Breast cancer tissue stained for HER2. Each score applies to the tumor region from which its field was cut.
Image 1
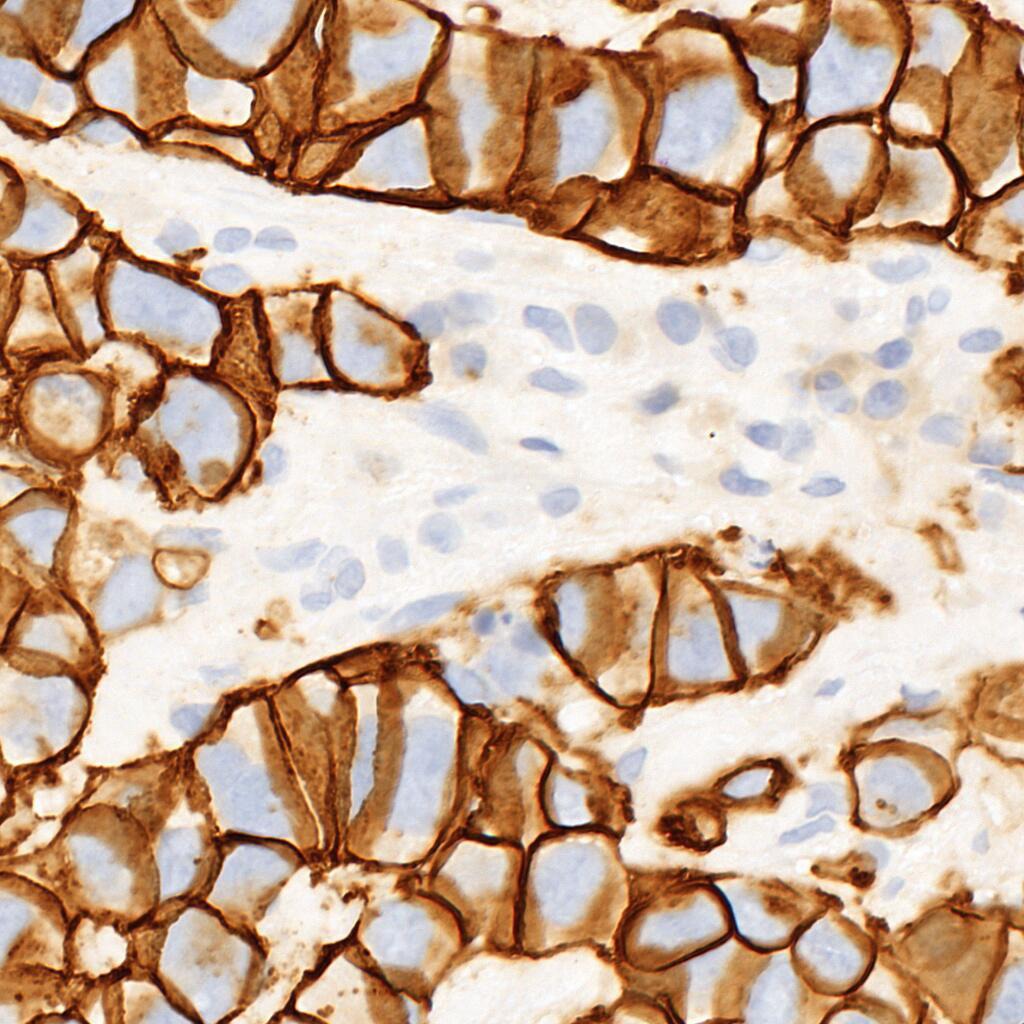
The region is positive for HER2 by immunohistochemistry (score 3+).
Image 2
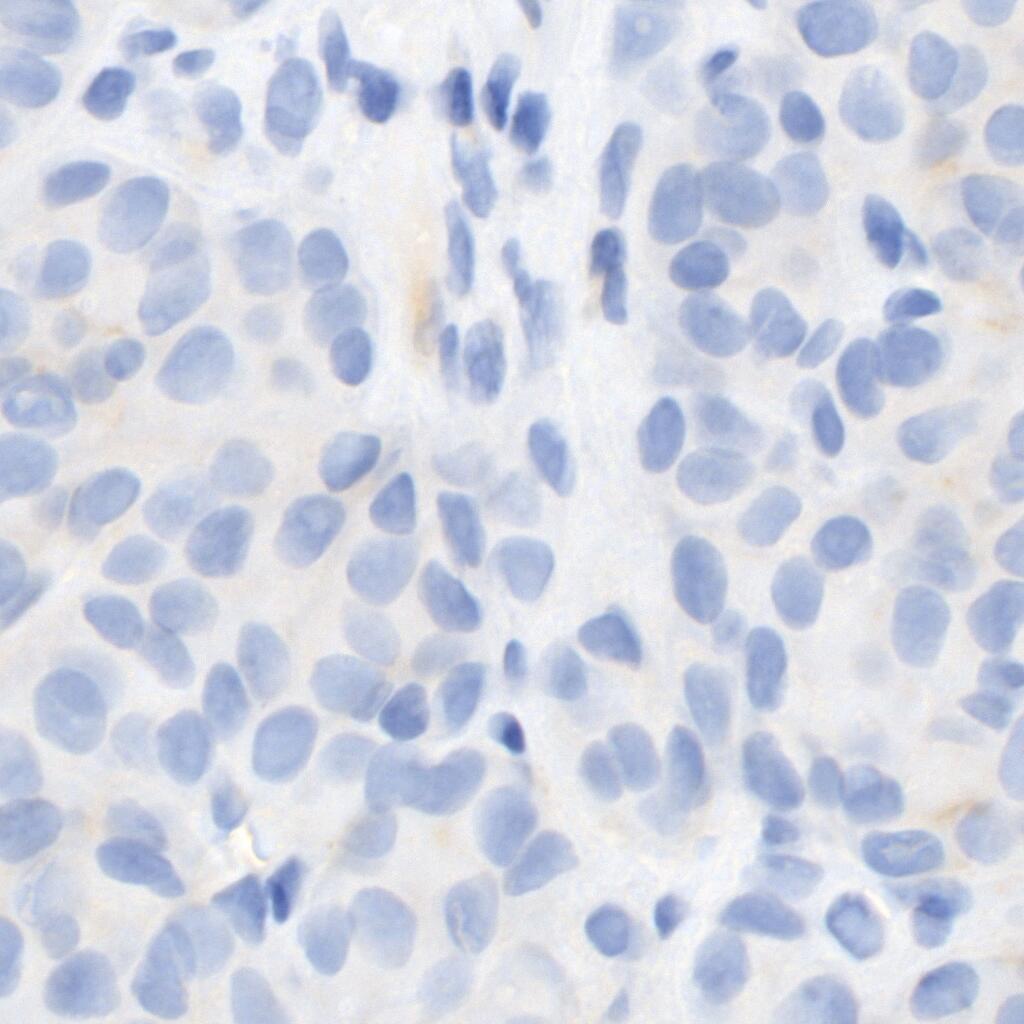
The region scores 0, which is negative.
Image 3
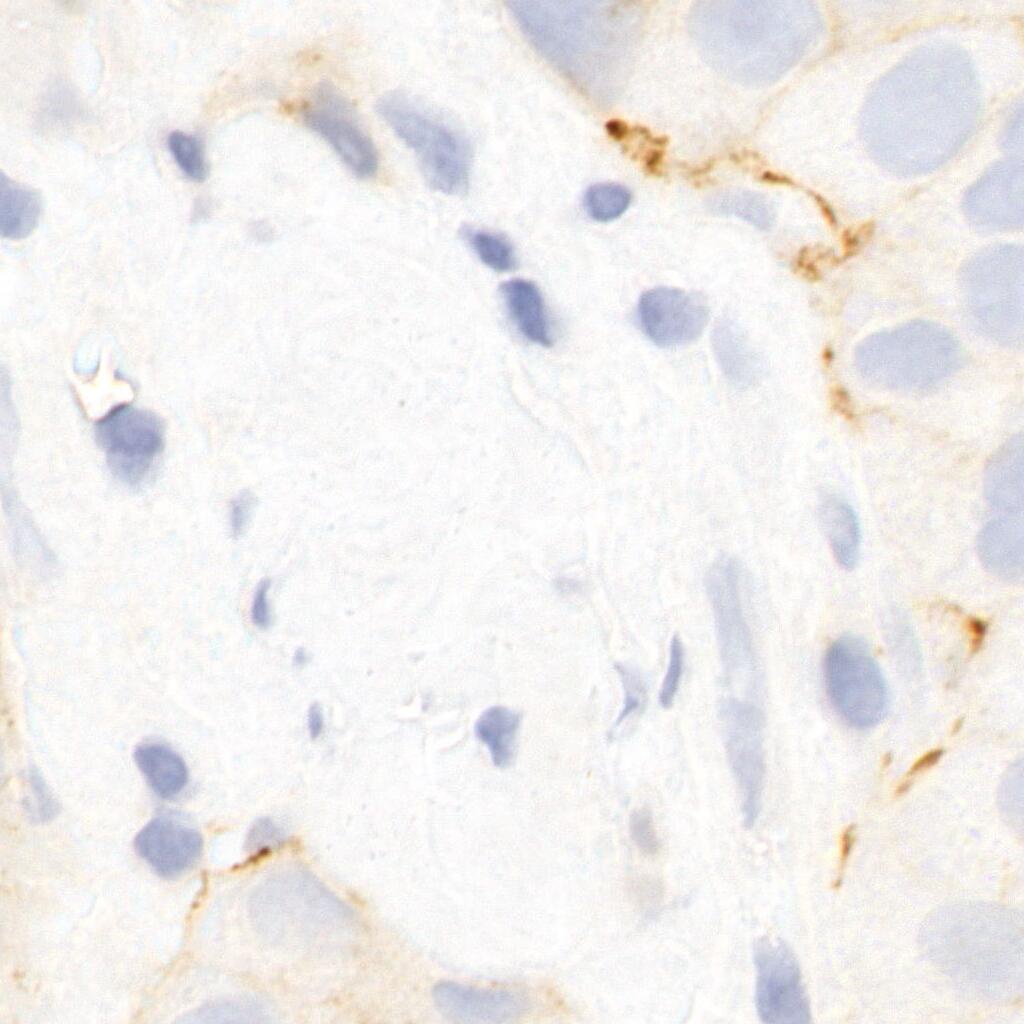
The region is negative for HER2 by immunohistochemistry (score 1+).
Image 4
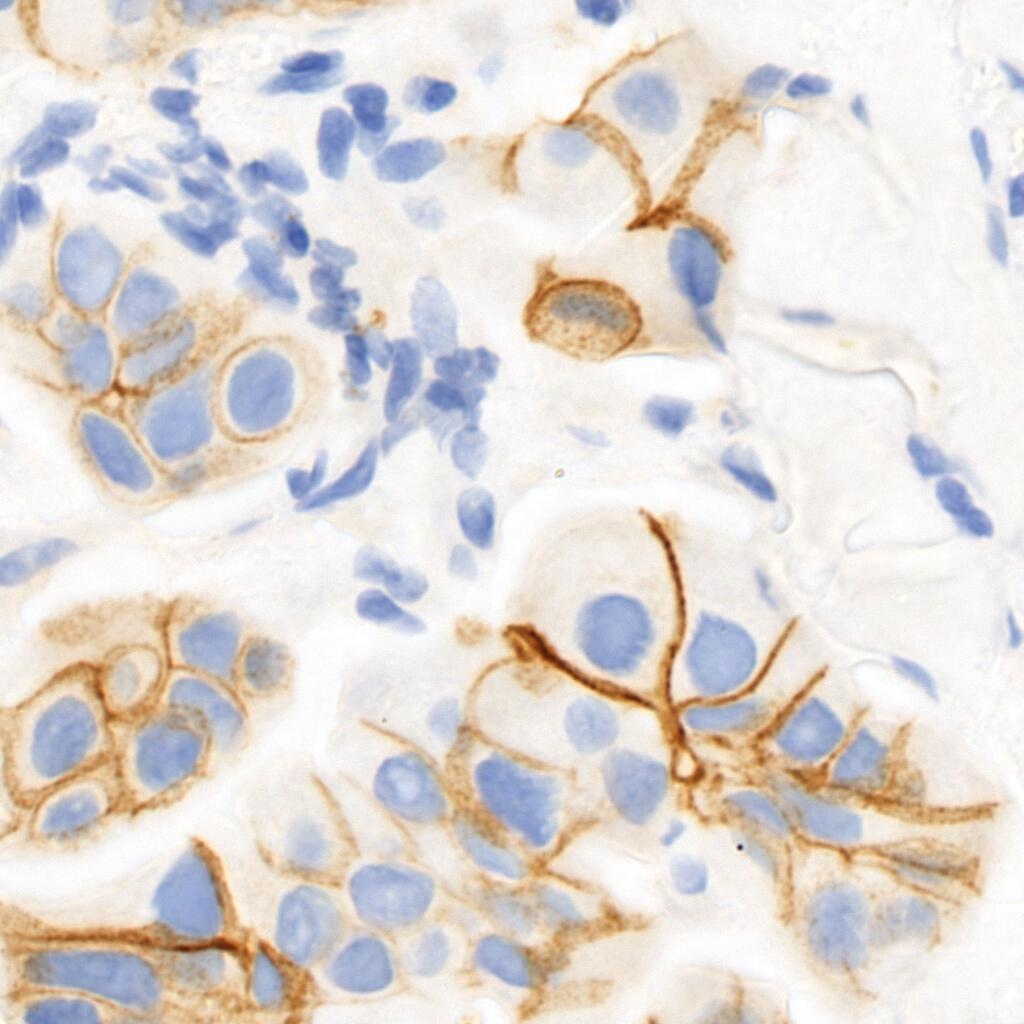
The region is equivocal for HER2 by immunohistochemistry (score 2+).